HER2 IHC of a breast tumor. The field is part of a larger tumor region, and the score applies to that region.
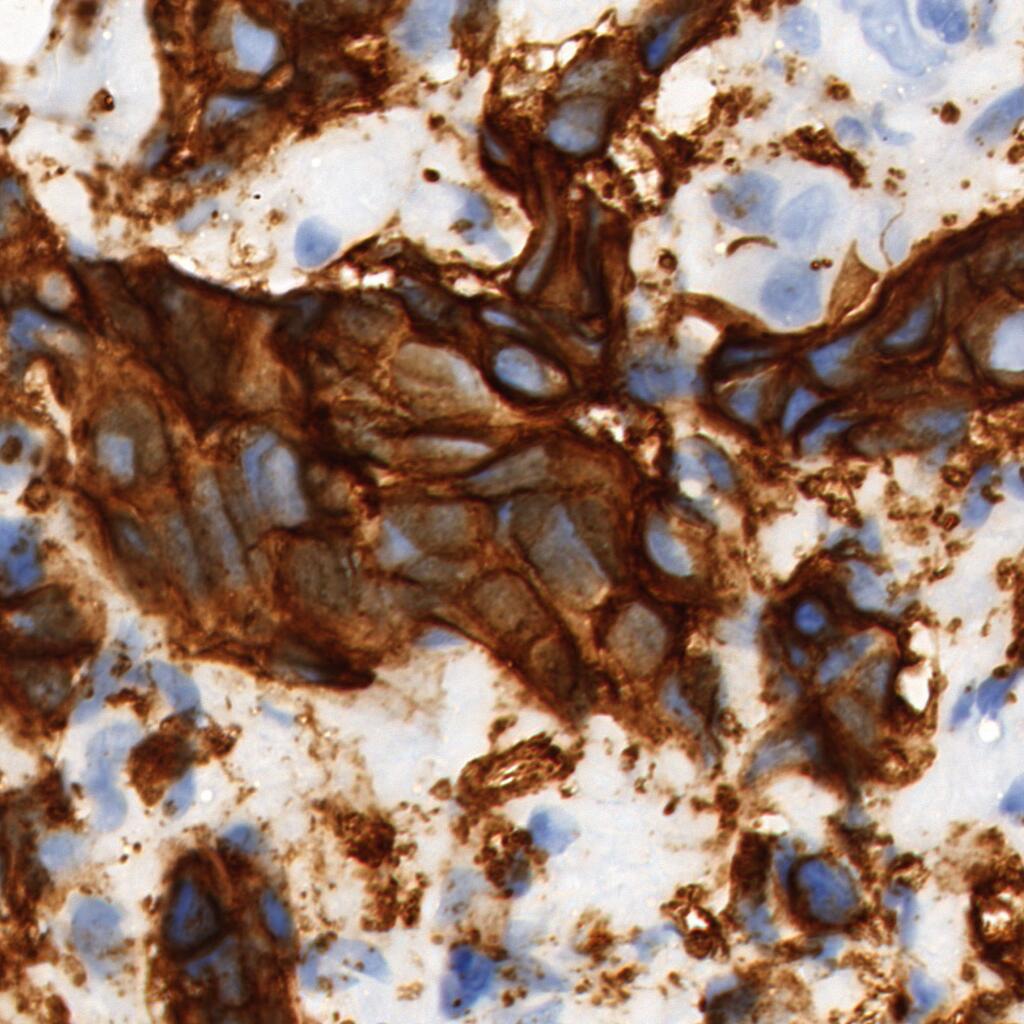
{"region_her2_ihc_score": "3+", "interpretation": "positive"}